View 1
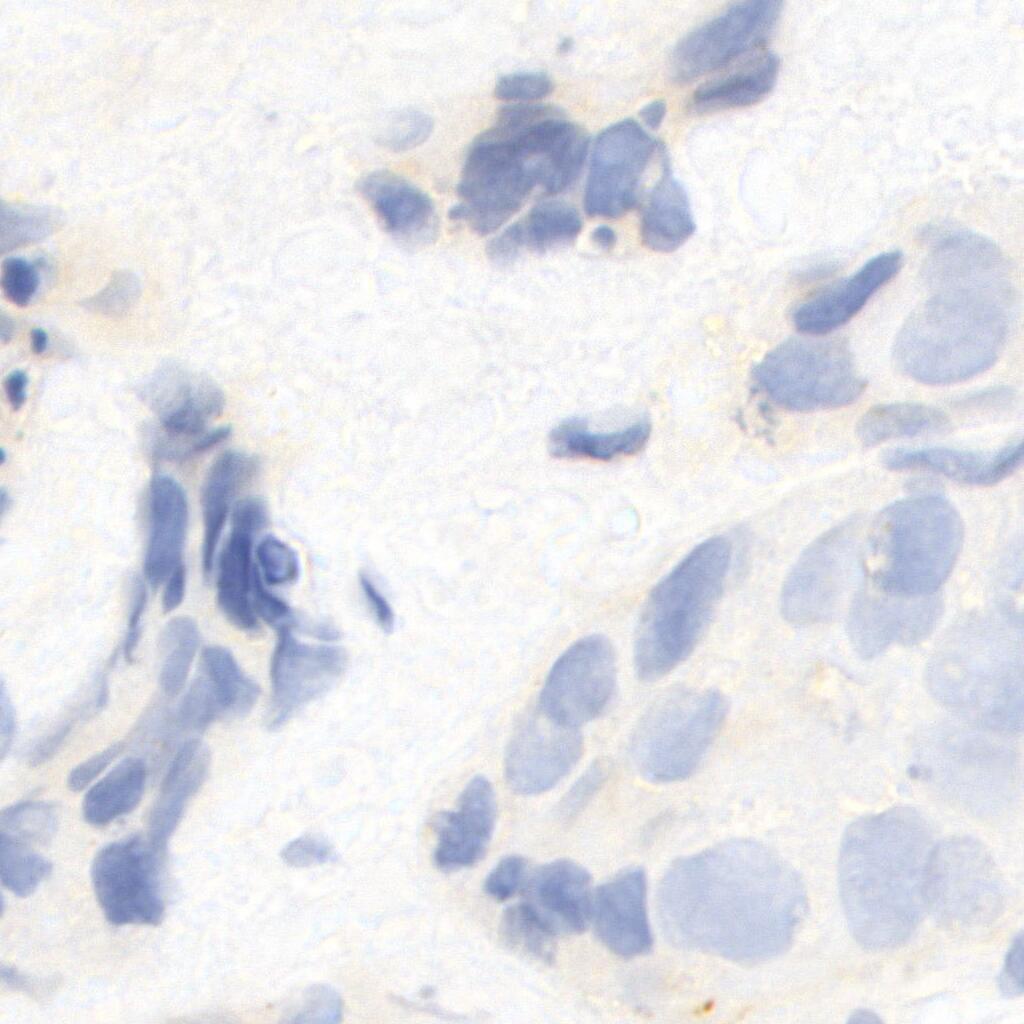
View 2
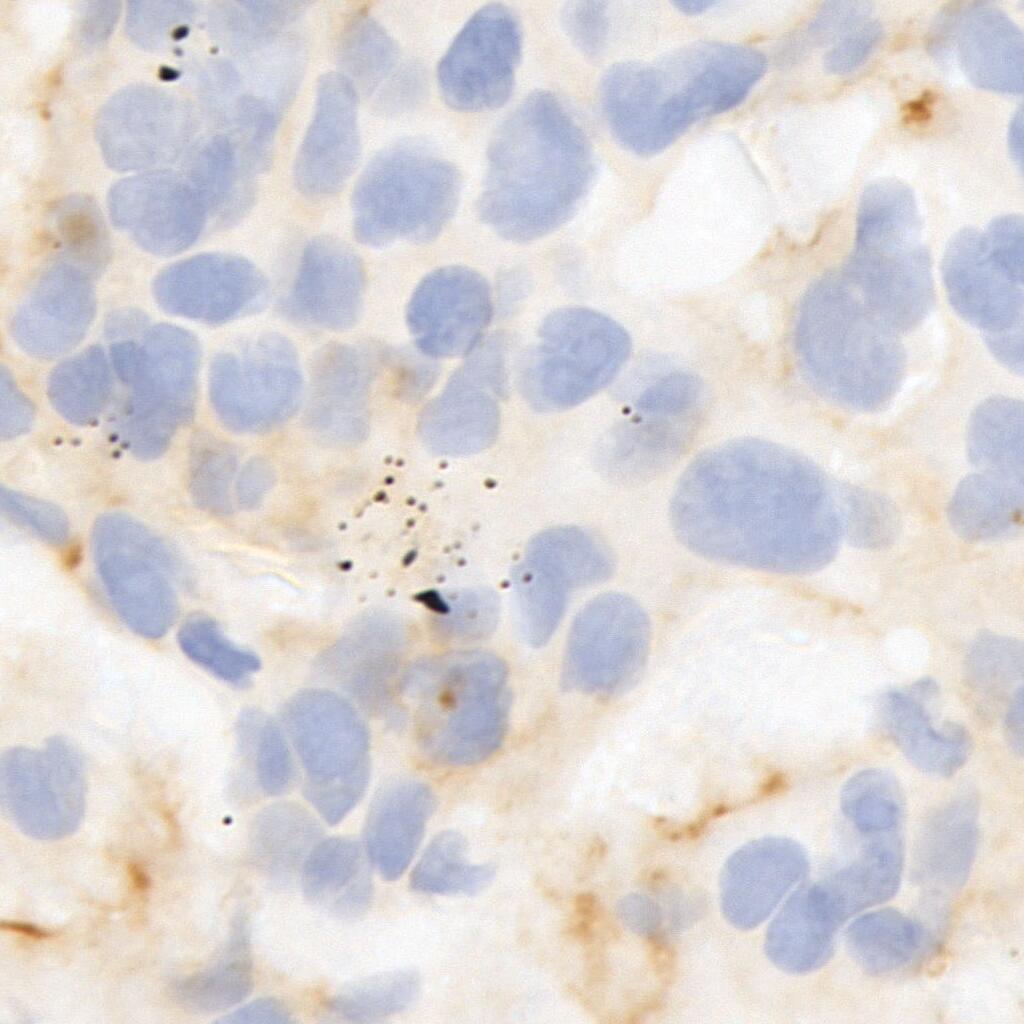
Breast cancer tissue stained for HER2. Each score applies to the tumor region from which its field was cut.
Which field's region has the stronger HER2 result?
The region of View 2 (1+) scores higher than the region of View 1 (0).
View 1: negative.
View 2: negative.